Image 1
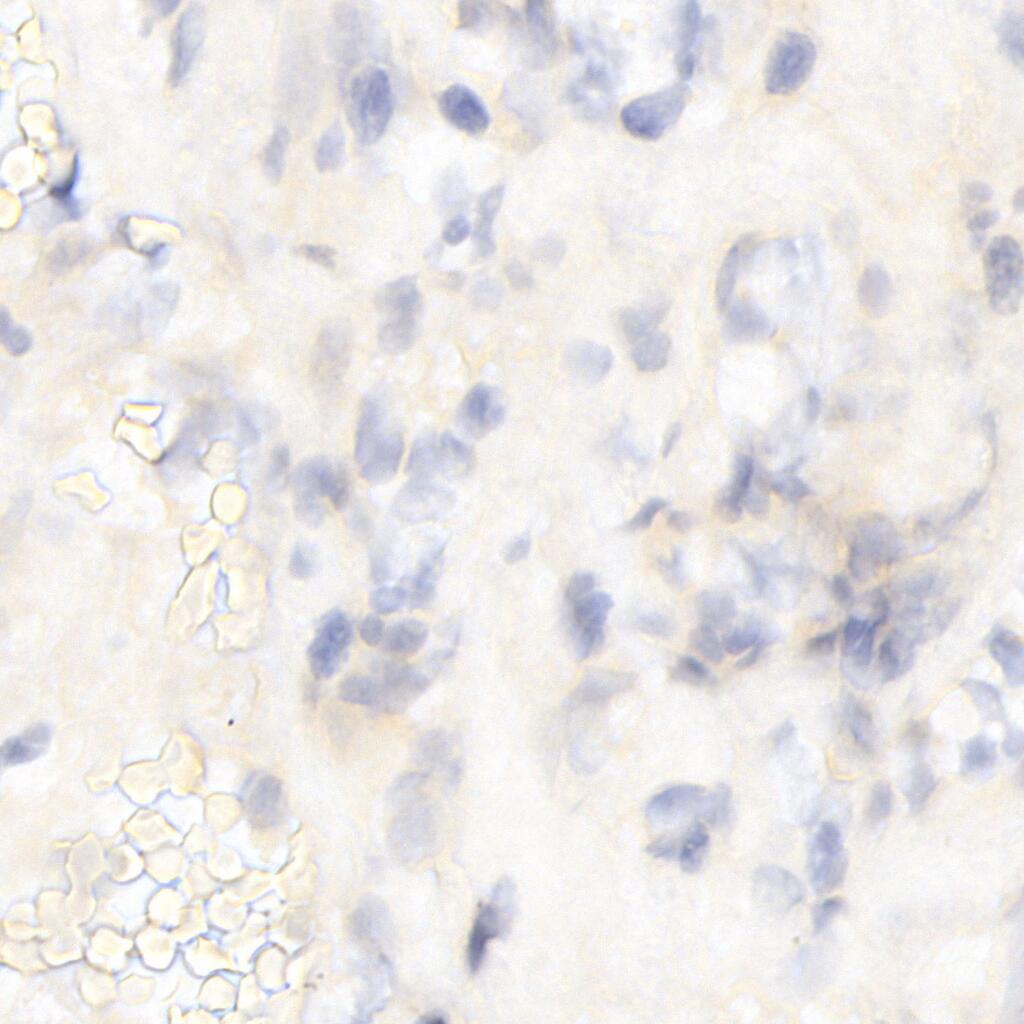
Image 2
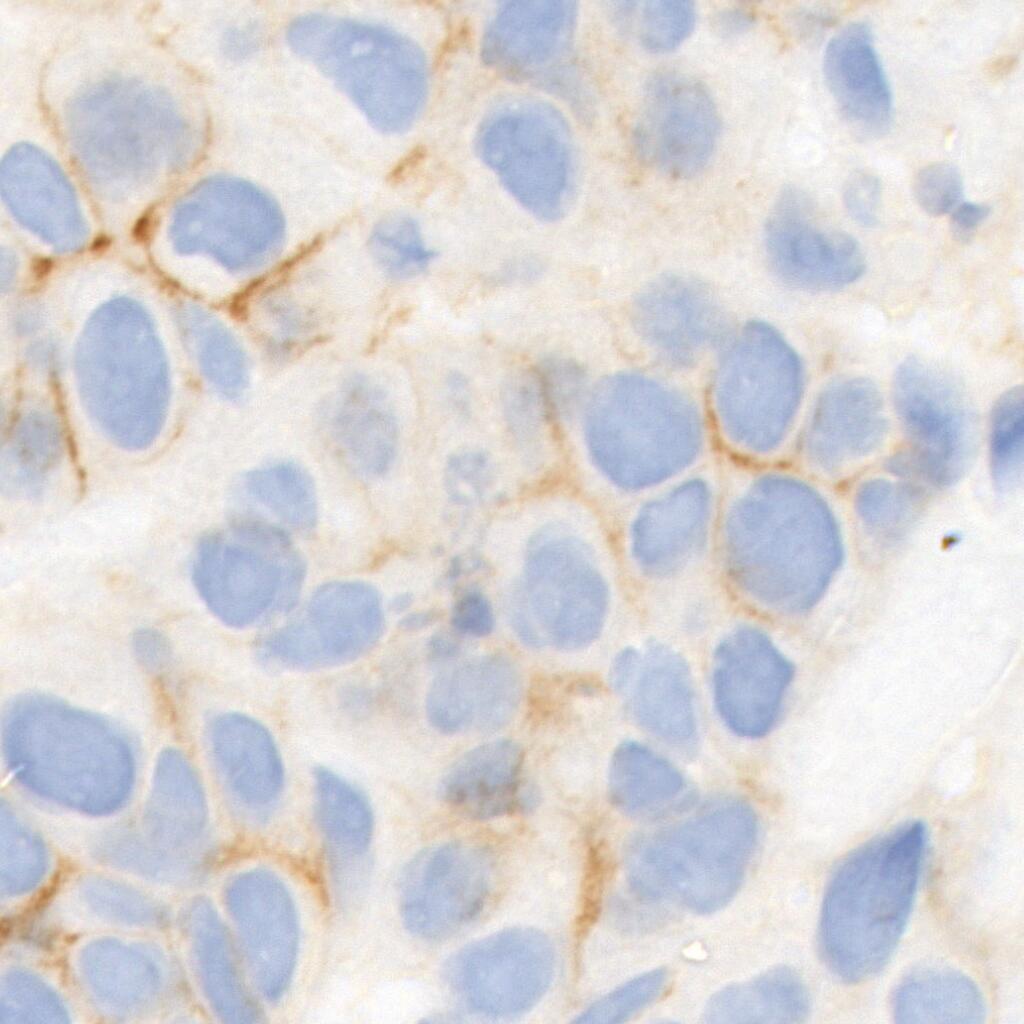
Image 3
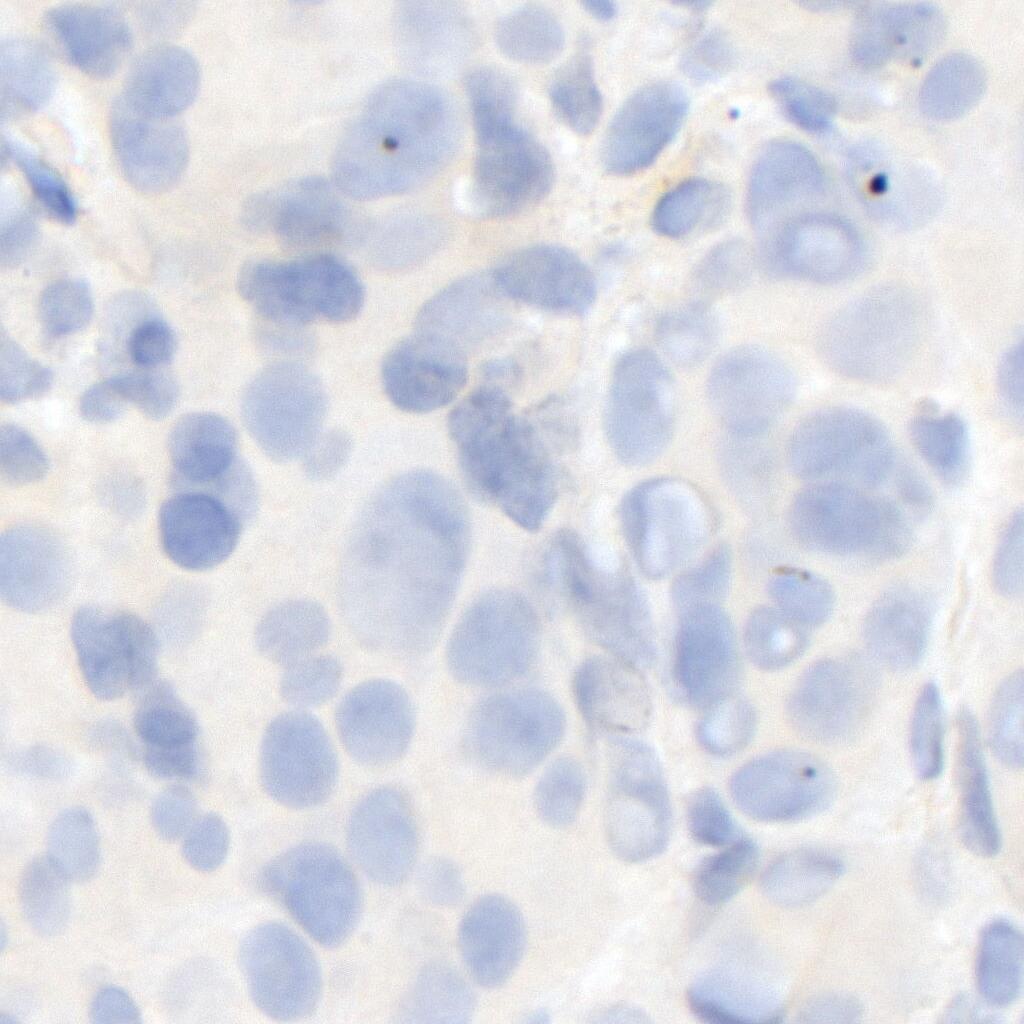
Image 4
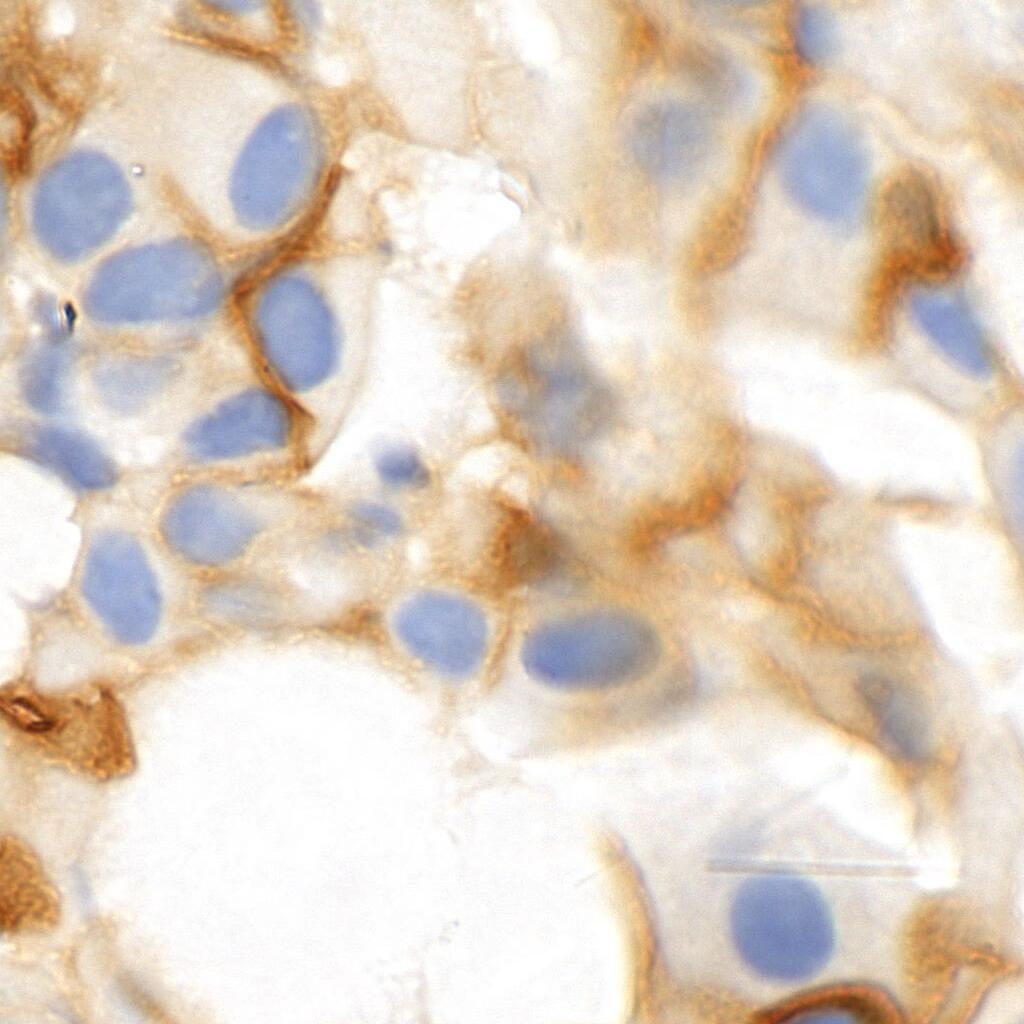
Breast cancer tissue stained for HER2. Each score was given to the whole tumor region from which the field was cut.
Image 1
Region's HER2 IHC score: 0 (negative).
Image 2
The region scores 1+, a score defined as faint or weak, incomplete membrane staining. The result is negative.
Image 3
IHC score of the tumor region: 0, negative.
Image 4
The region scores 2+, a score defined as weak to moderate complete membrane staining in more than 10% of tumor cells. The result is equivocal.